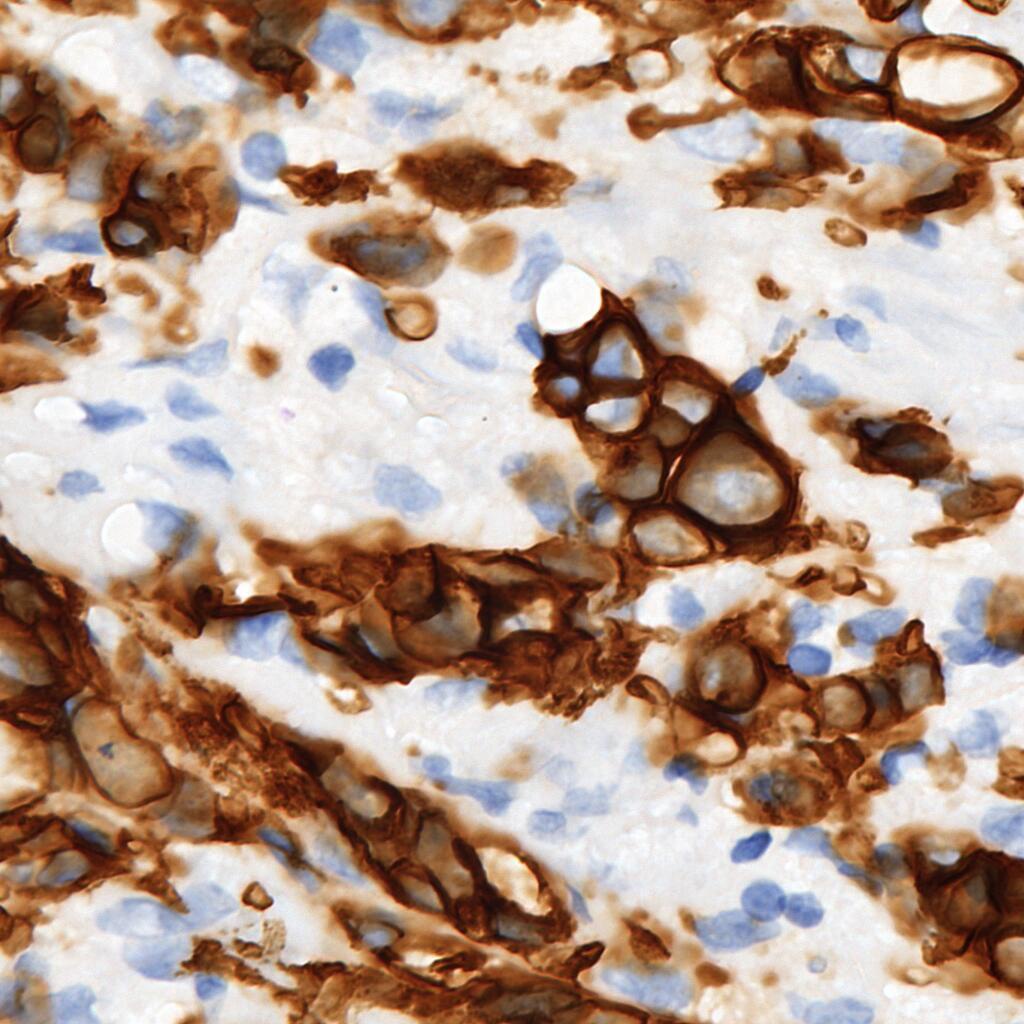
Breast cancer tissue stained for HER2.
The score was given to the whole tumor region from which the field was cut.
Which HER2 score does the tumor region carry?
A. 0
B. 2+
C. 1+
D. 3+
D. 3+